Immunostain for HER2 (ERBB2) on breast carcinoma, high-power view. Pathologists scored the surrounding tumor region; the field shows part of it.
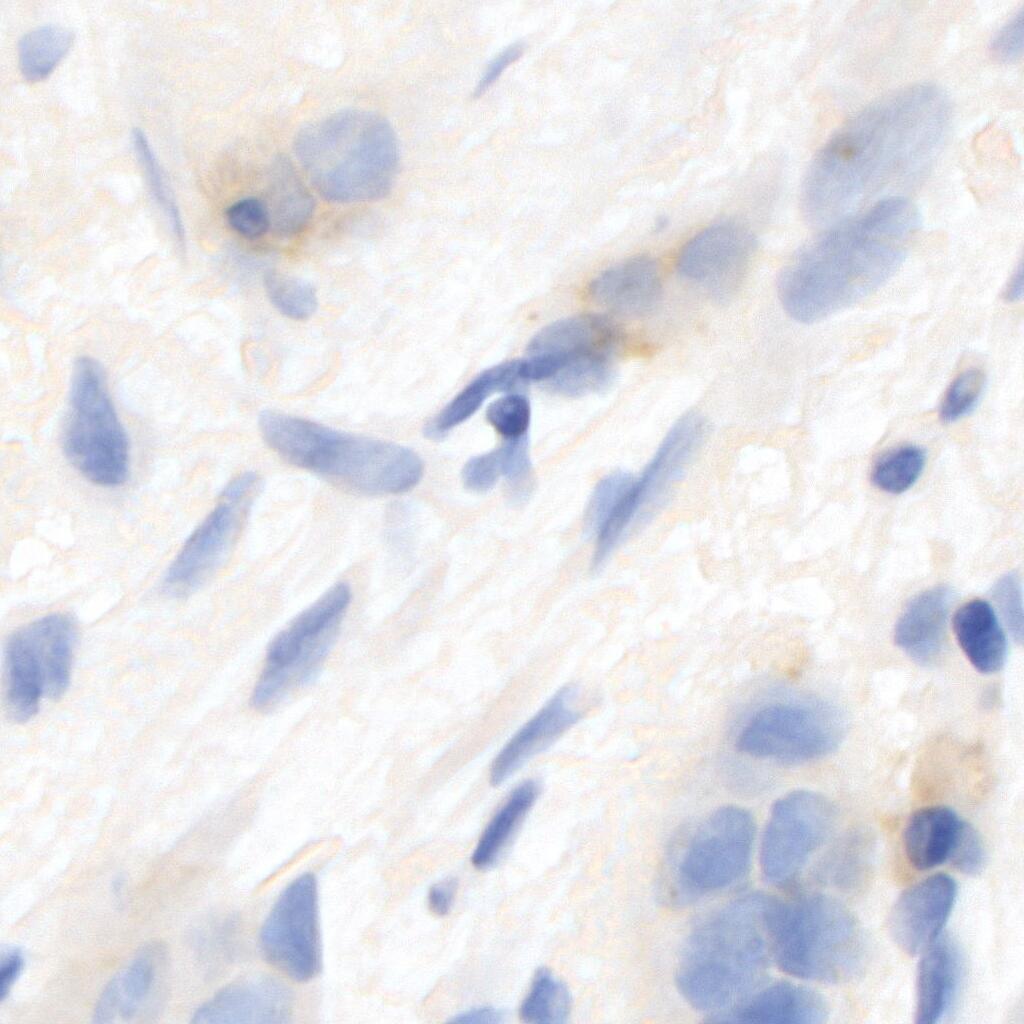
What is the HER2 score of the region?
The region scores 1+, which is negative. One field does not decide a patient's score, which is read over all tumor cells in the specimen.